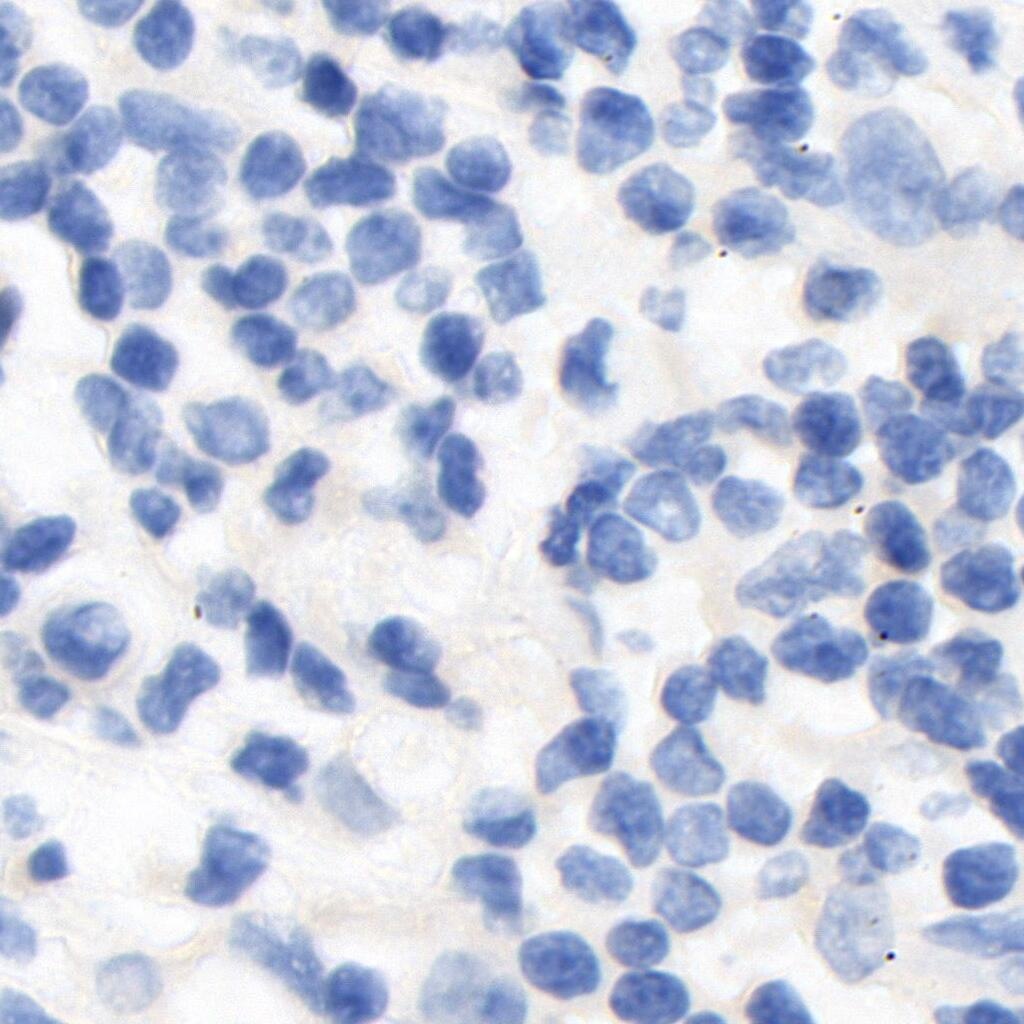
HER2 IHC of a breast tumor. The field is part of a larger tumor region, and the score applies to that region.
{"region_her2_score": "0", "interpretation": "negative"}